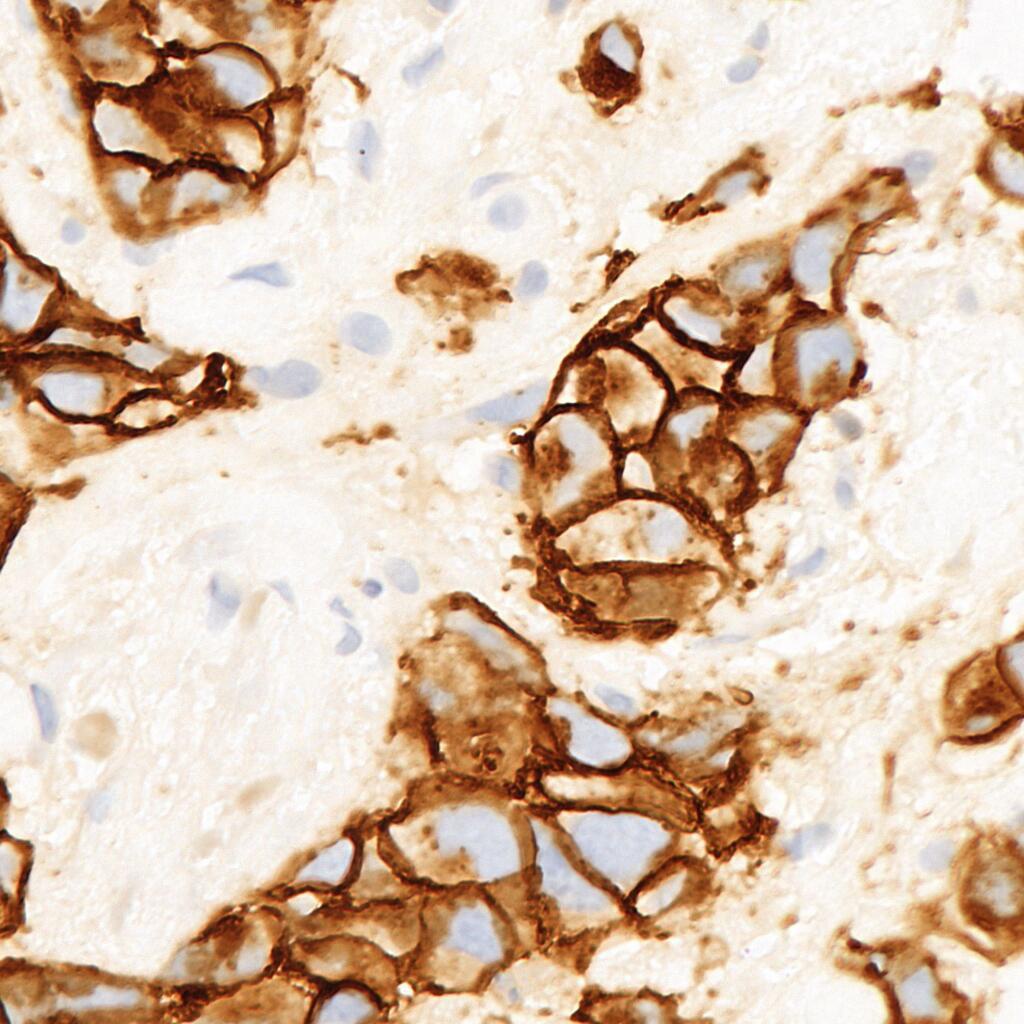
HER2 immunohistochemistry of breast cancer at high magnification.
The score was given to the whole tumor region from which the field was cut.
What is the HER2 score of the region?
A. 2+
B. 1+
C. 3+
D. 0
C. 3+